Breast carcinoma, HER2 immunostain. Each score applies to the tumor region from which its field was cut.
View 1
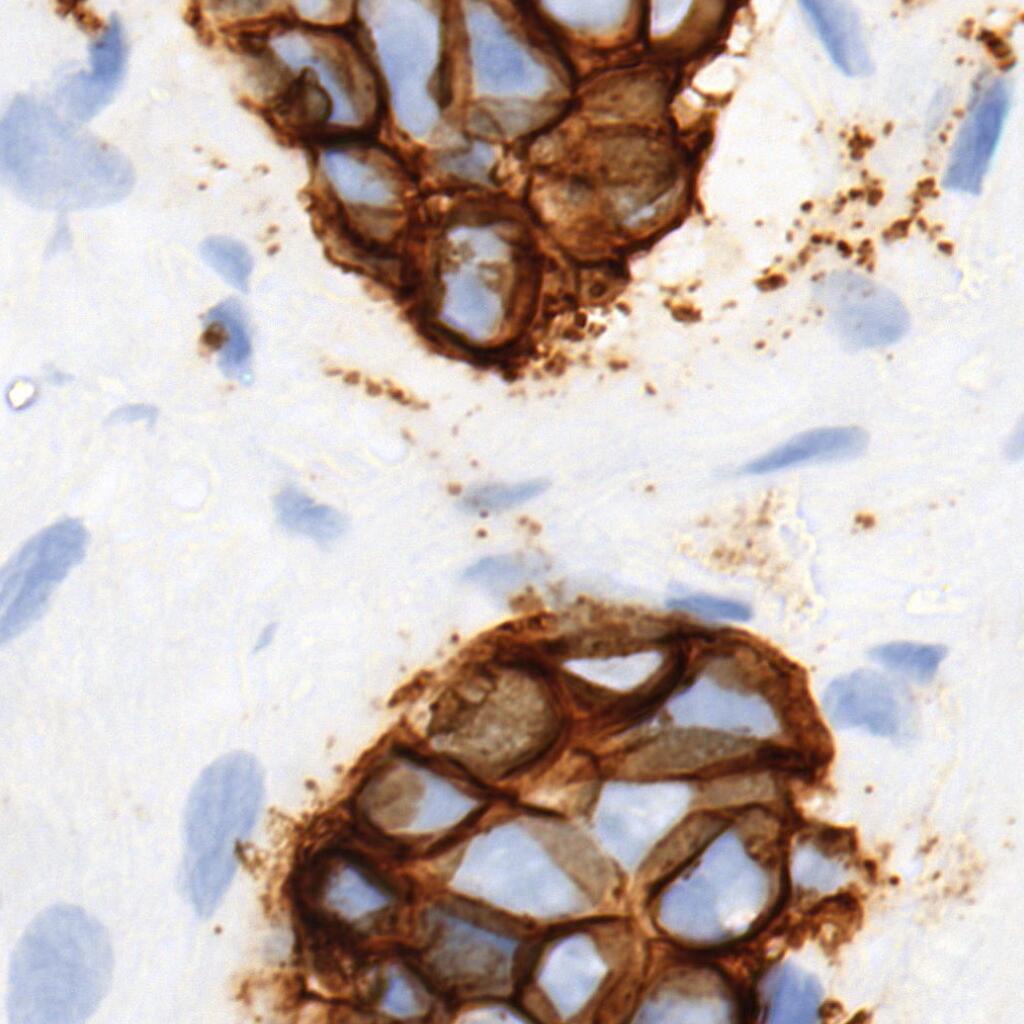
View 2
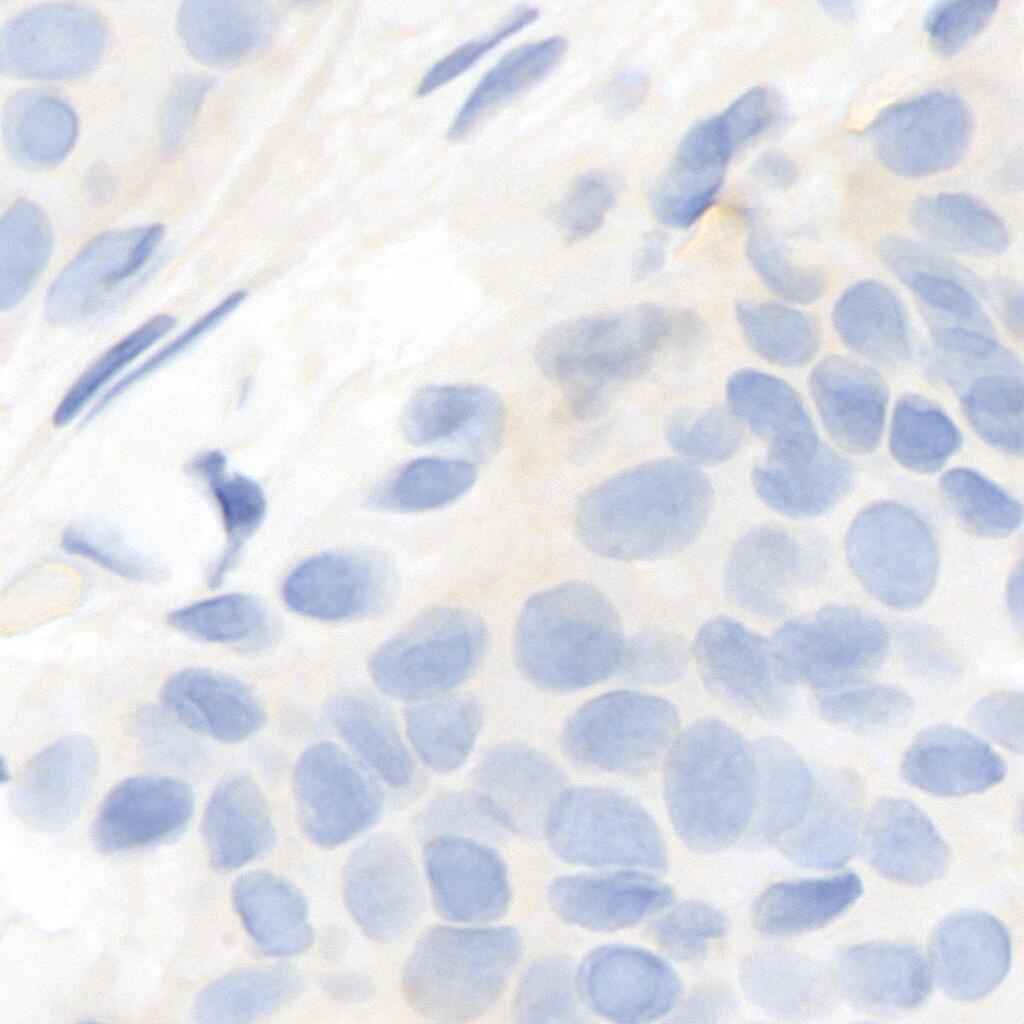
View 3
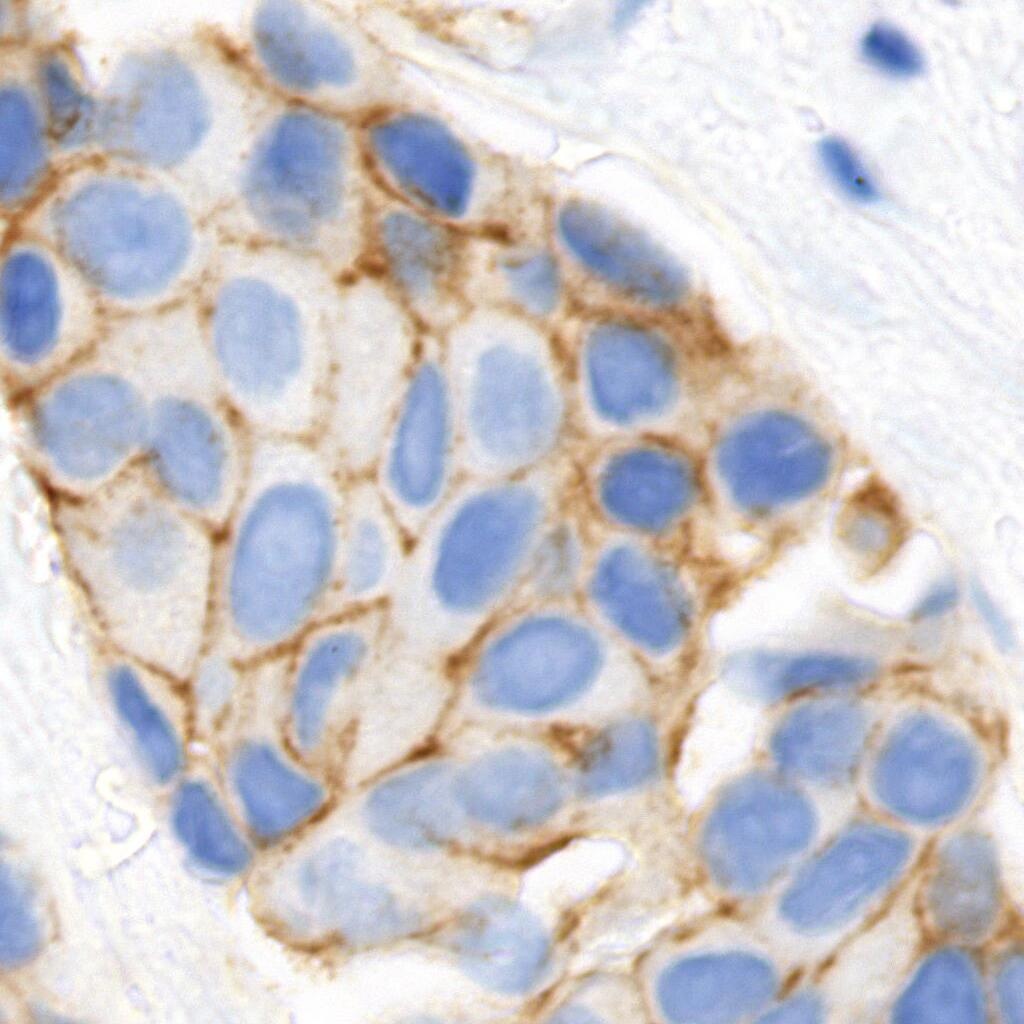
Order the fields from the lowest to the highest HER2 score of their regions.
View 2 (0), View 3 (2+), View 1 (3+).
View 1: positive.
View 2: negative.
View 3: equivocal.